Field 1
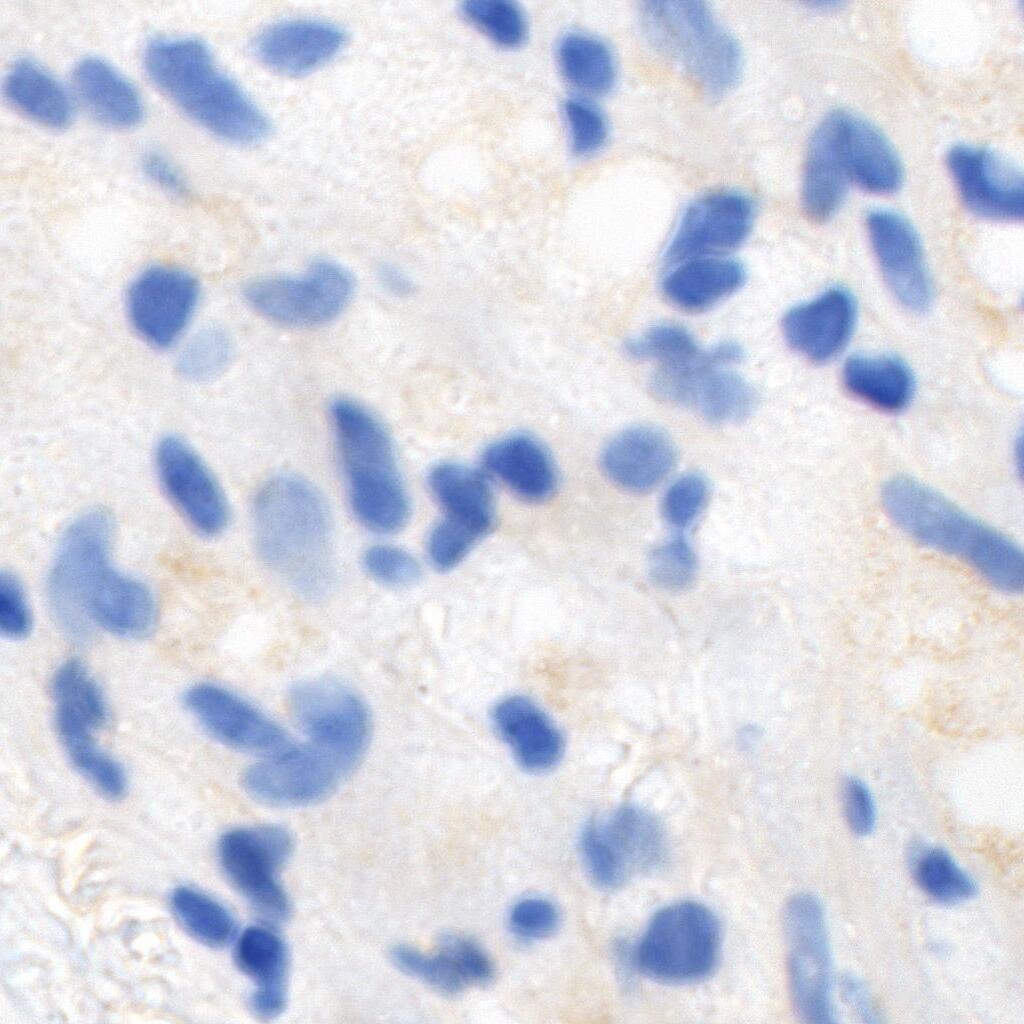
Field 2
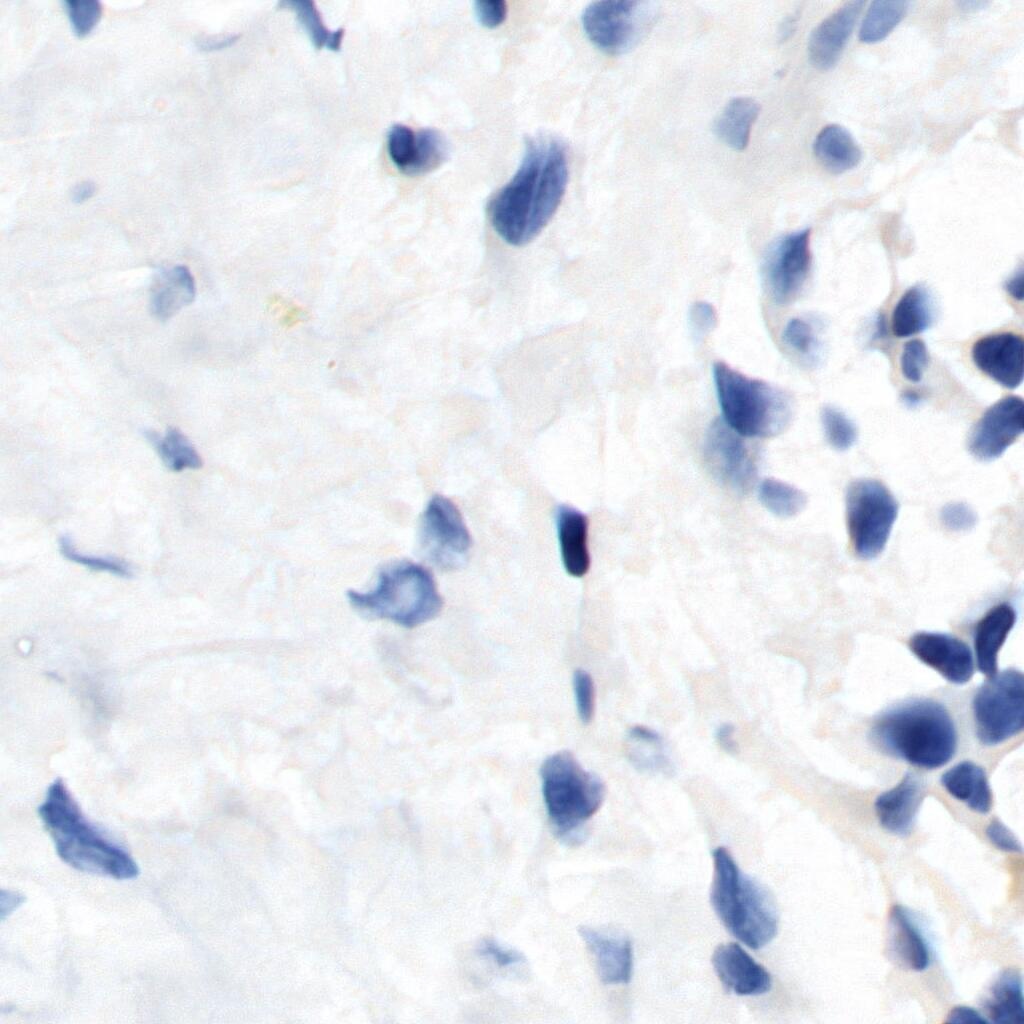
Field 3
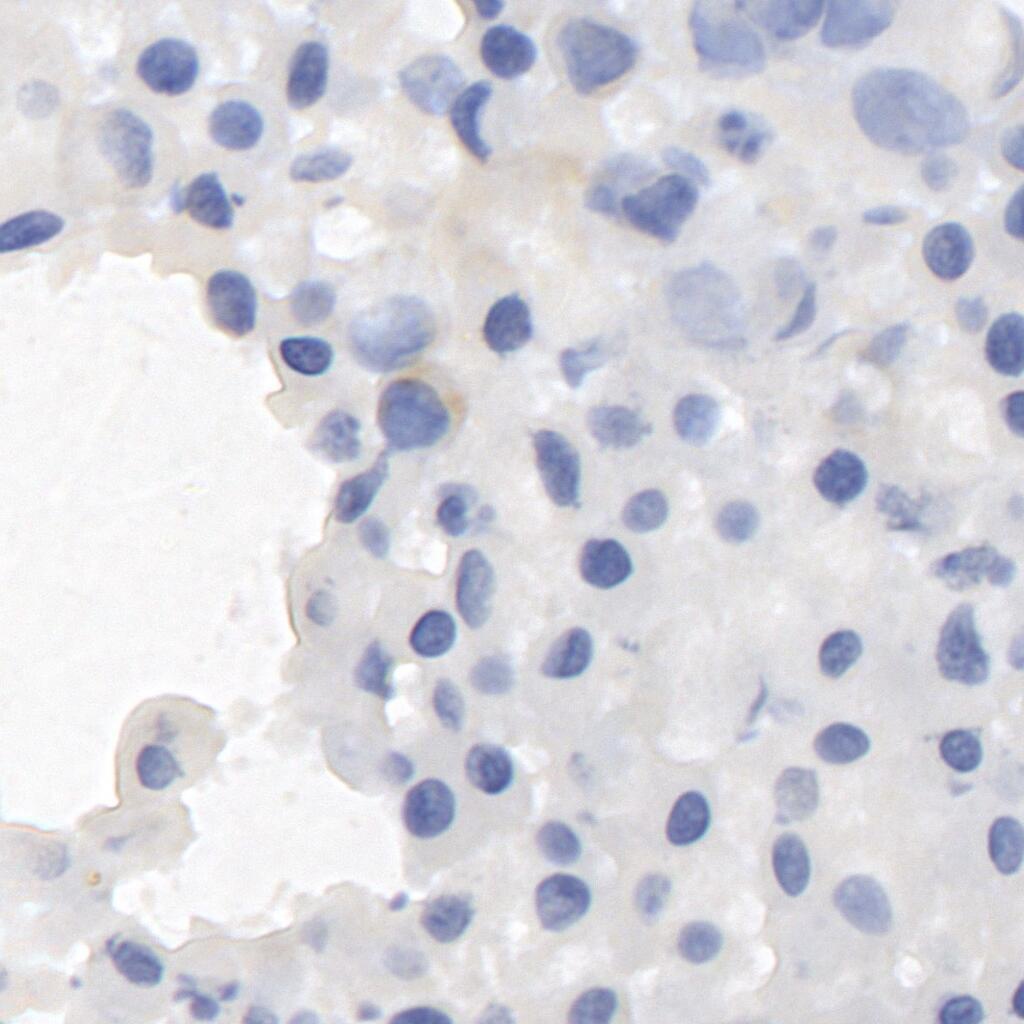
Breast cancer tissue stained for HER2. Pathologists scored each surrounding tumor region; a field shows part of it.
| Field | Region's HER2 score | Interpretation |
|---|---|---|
| 1 | 0 | negative |
| 2 | 0 | negative |
| 3 | 0 | negative |